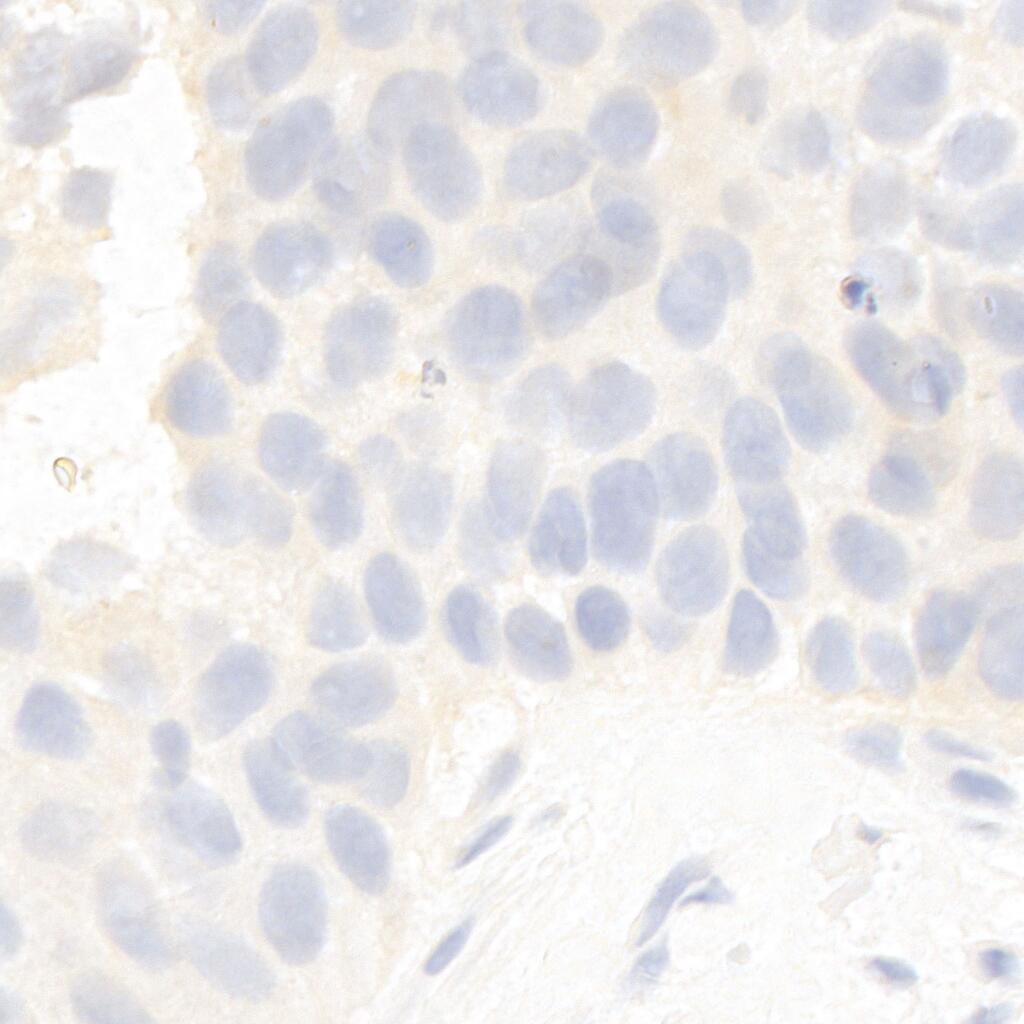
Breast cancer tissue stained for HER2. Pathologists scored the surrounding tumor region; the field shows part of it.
Region's HER2 IHC score: 0, negative.